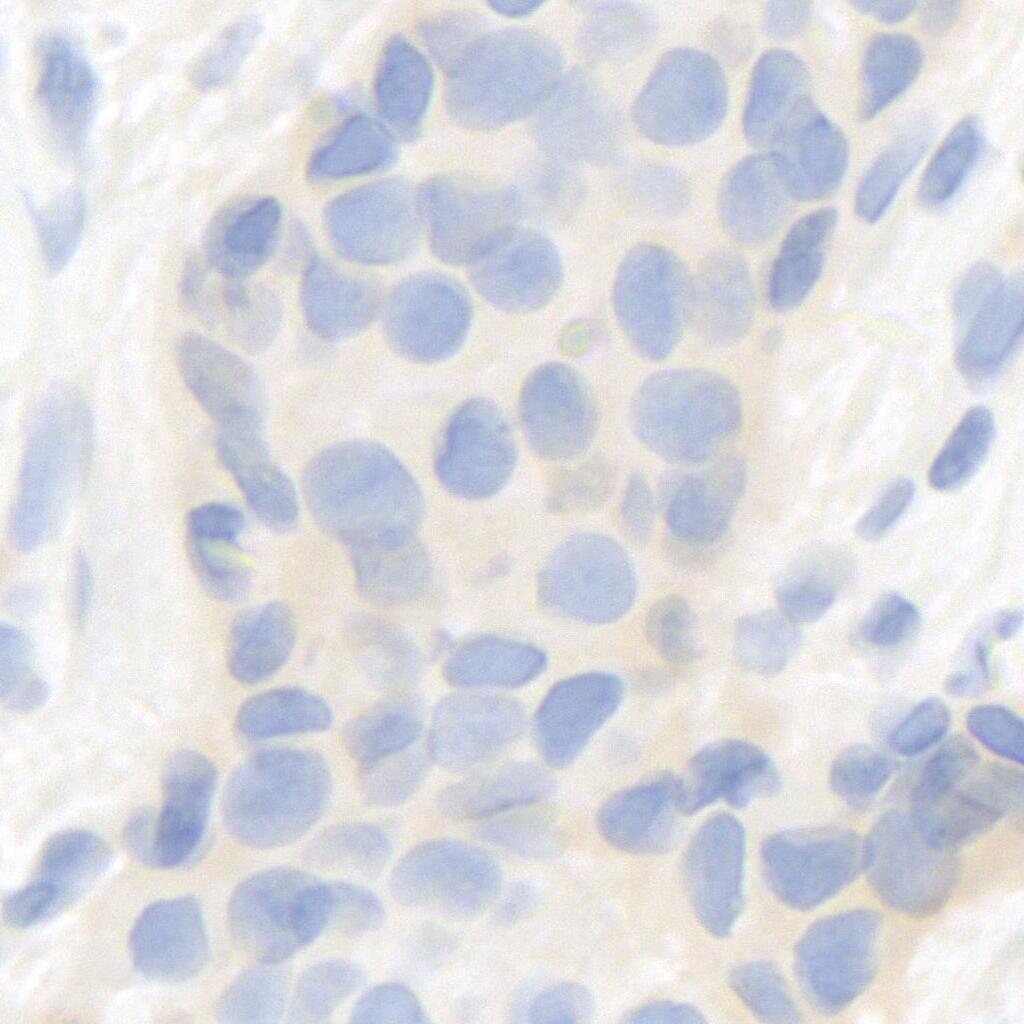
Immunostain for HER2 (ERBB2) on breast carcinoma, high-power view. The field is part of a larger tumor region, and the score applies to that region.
HER2 score of the region: 0
Interpretation: negative